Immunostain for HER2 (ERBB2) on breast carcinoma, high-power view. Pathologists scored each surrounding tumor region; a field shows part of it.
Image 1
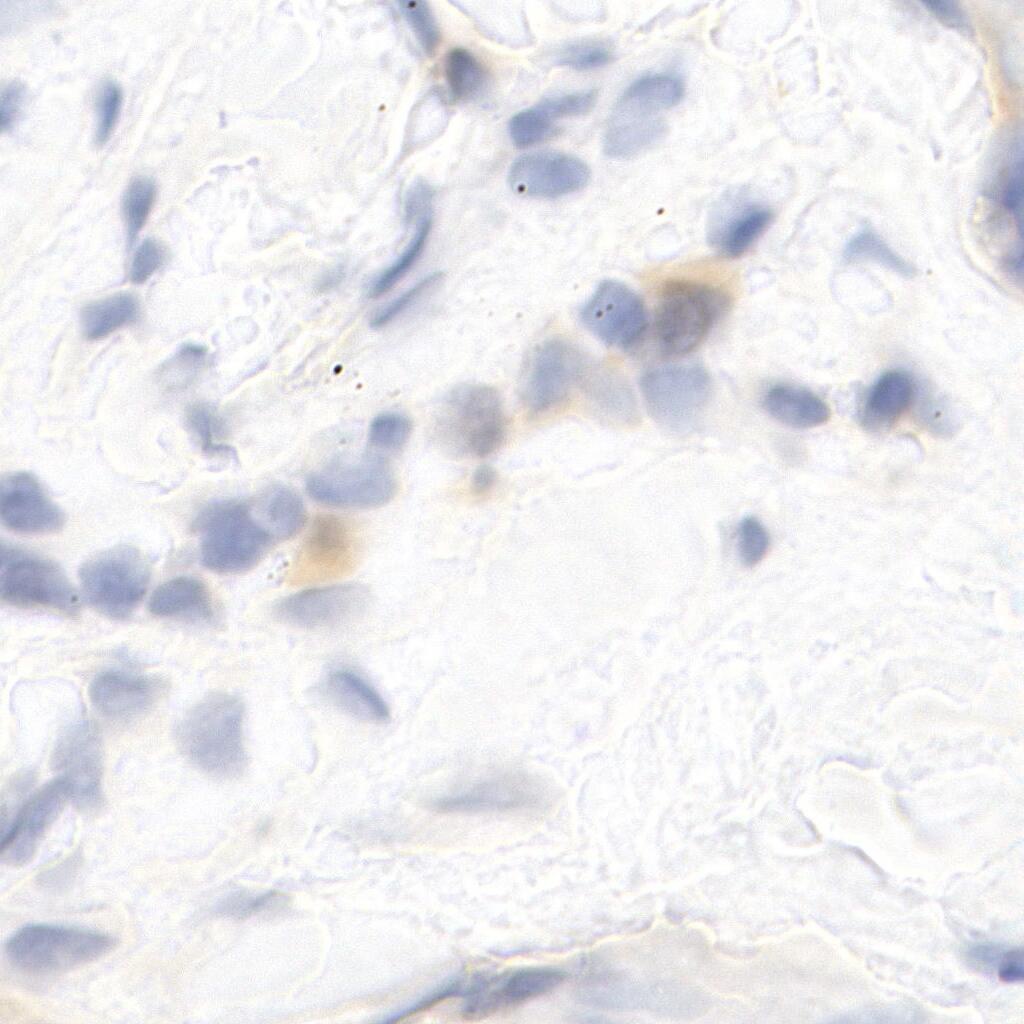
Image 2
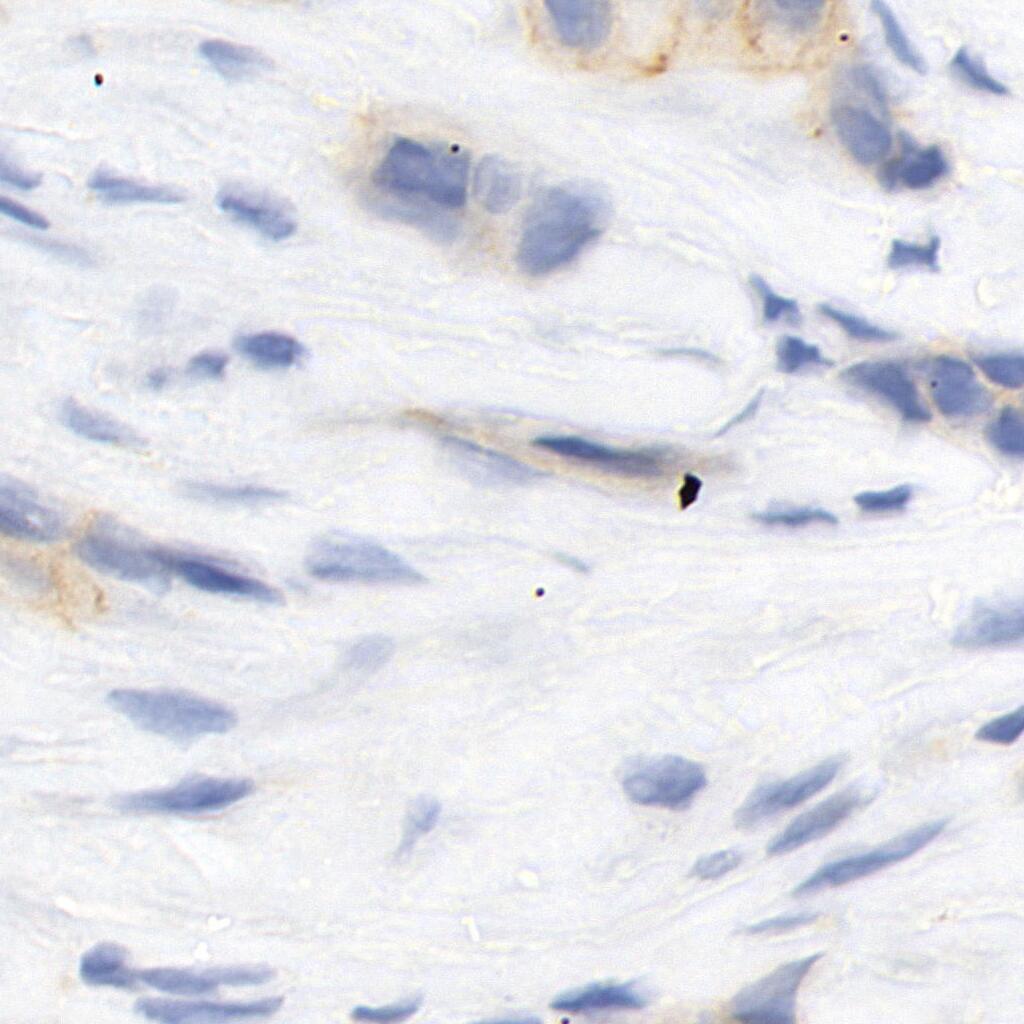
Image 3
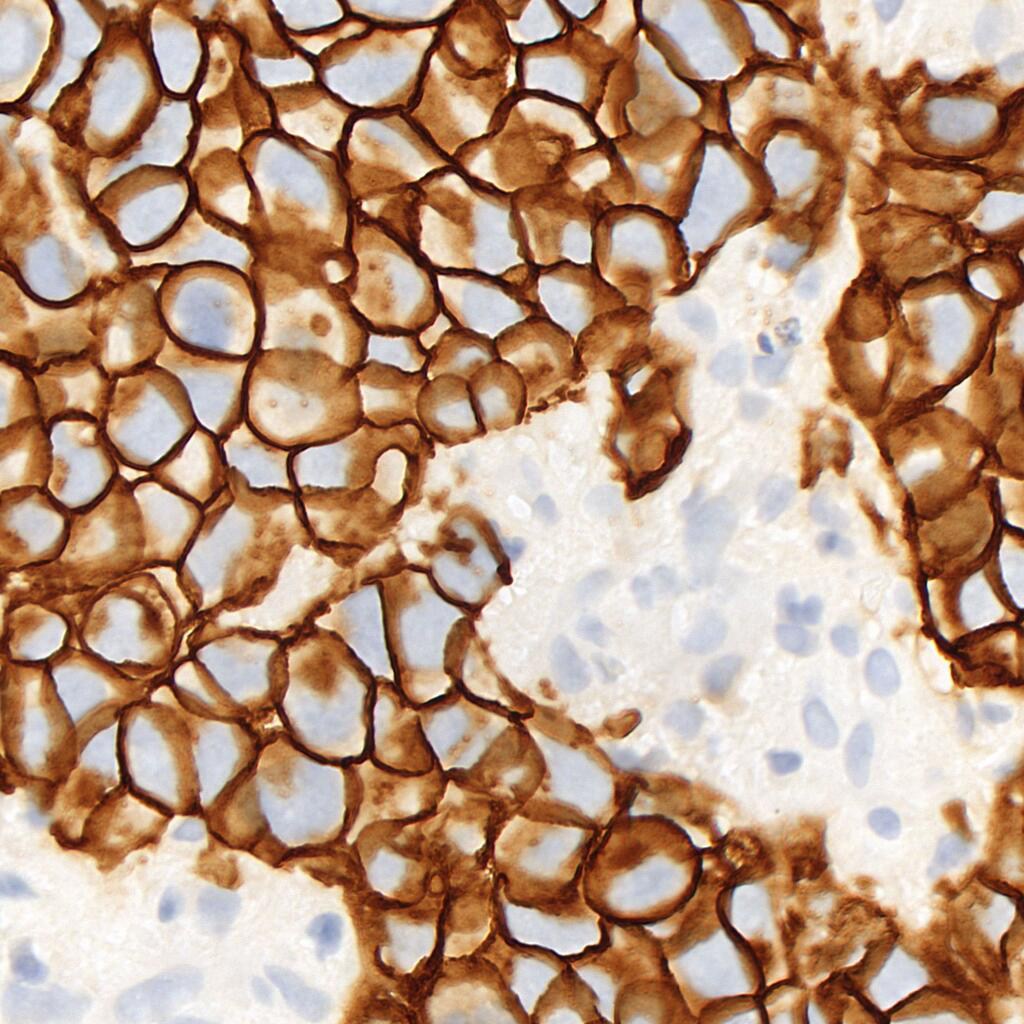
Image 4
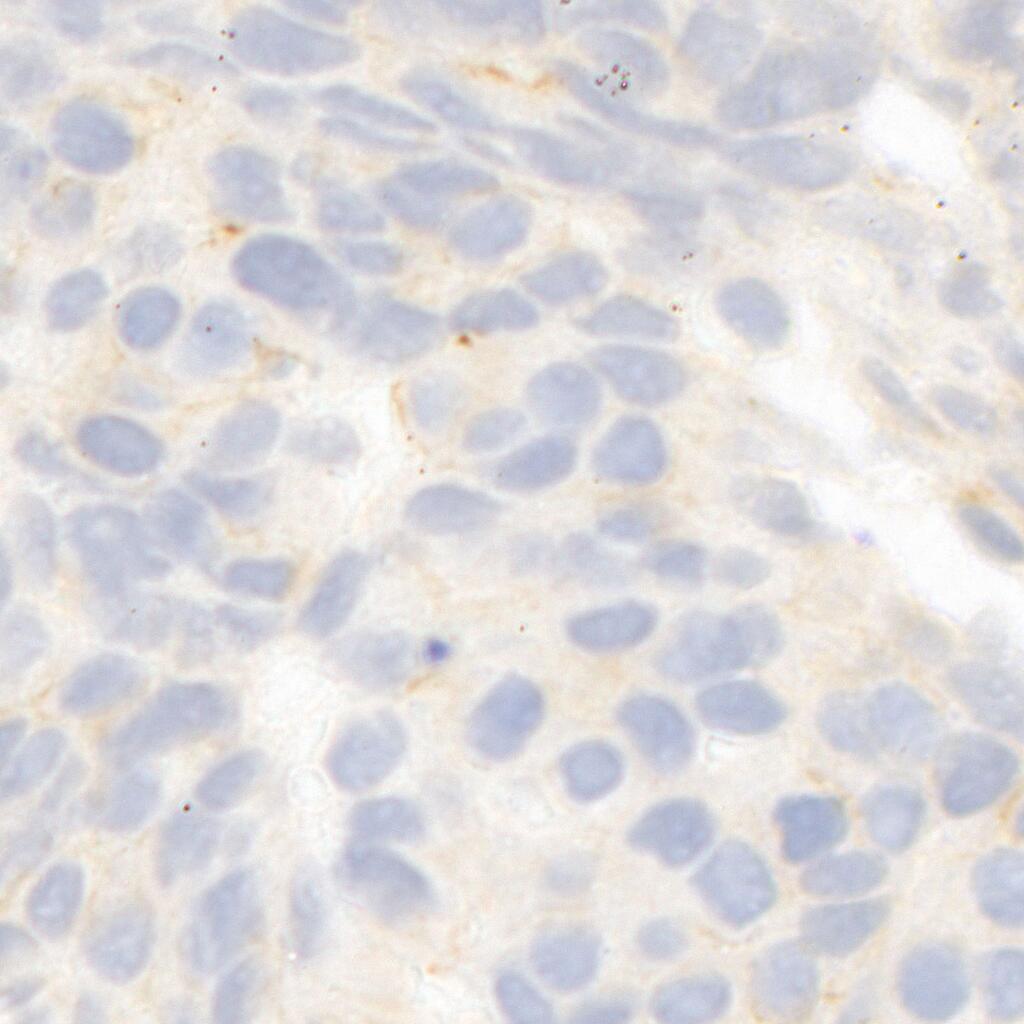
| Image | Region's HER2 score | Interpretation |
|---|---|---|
| 1 | 0 | negative |
| 2 | 1+ | negative |
| 3 | 3+ | positive |
| 4 | 0 | negative |